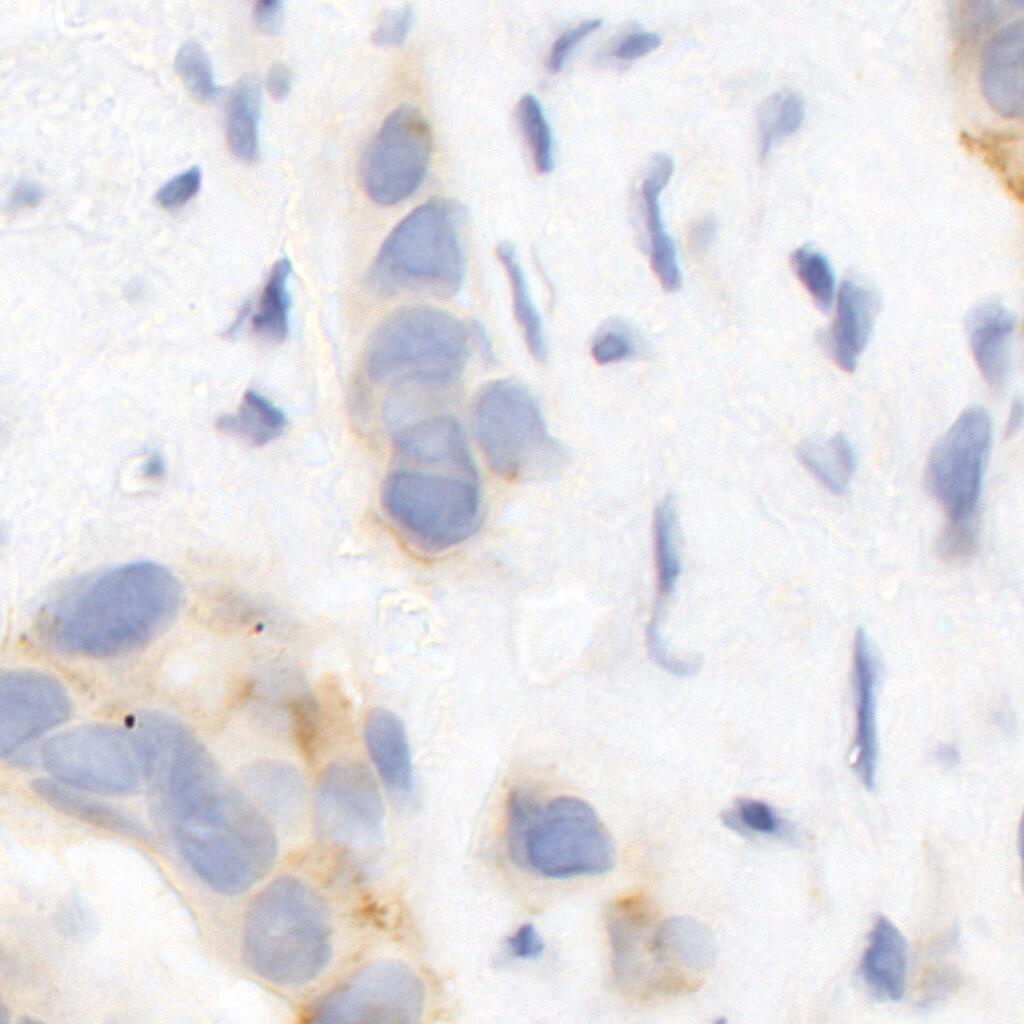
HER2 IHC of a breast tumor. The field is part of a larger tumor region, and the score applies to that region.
Region's HER2 IHC score: 1+ (negative).